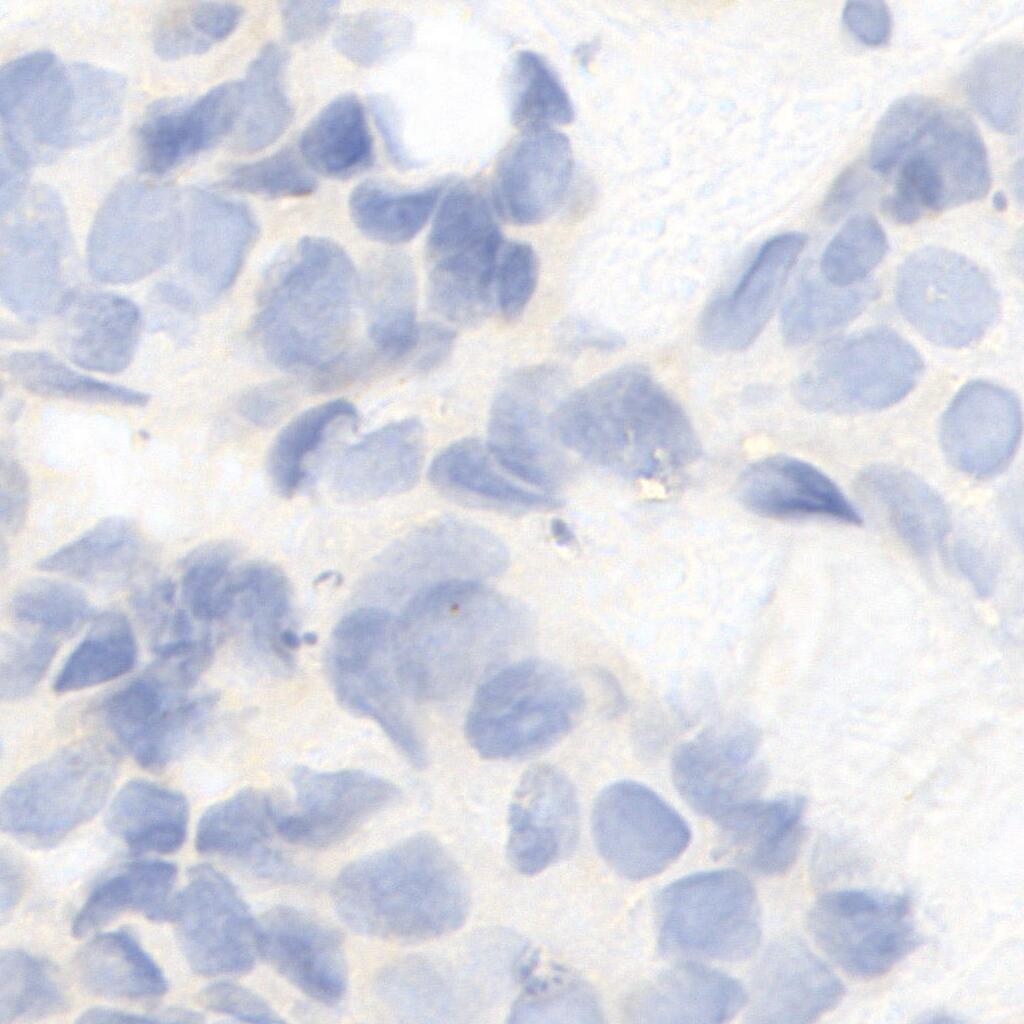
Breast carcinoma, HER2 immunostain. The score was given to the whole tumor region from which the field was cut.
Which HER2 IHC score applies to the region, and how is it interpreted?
IHC score of the tumor region: 0 (negative). One field does not decide a patient's score, which is read over all tumor cells in the specimen.